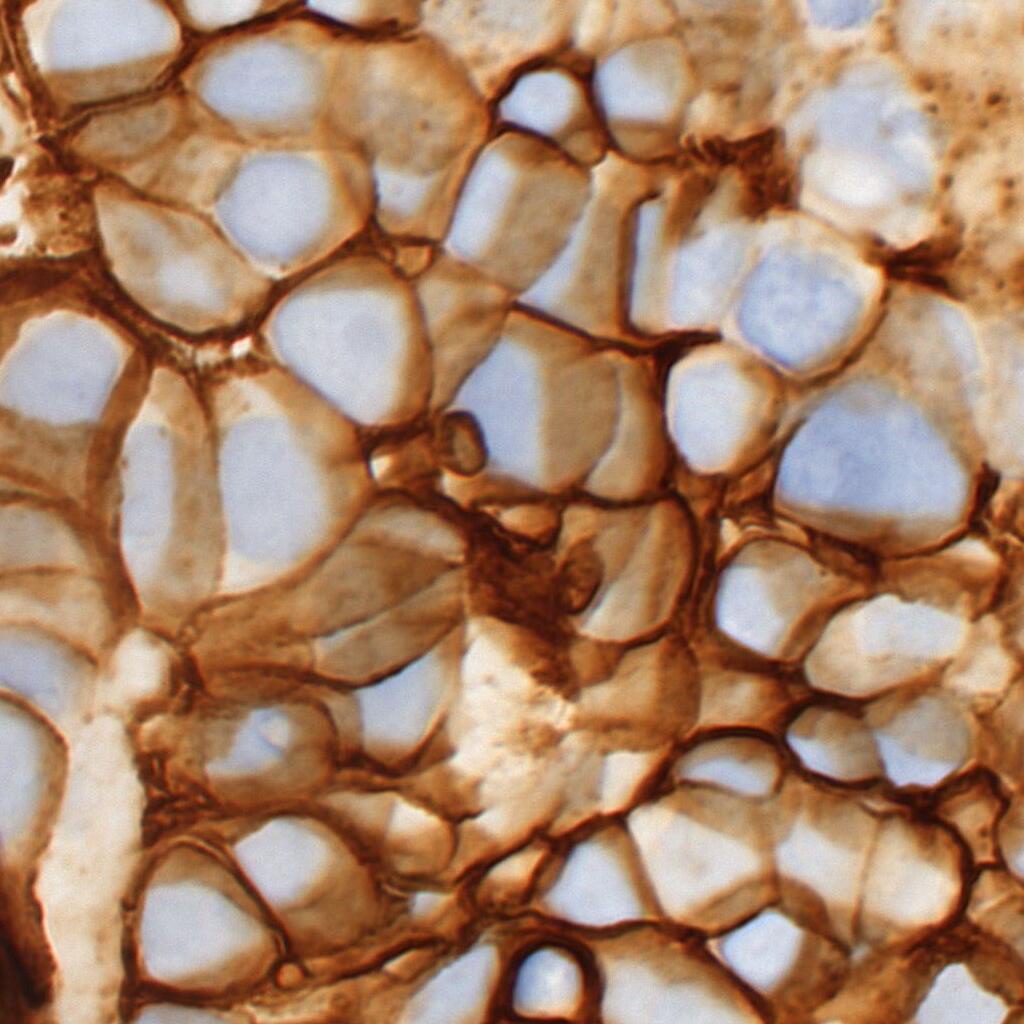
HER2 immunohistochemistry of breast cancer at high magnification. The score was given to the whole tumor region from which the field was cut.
HER2 score of the region: 3+
Interpretation: positive